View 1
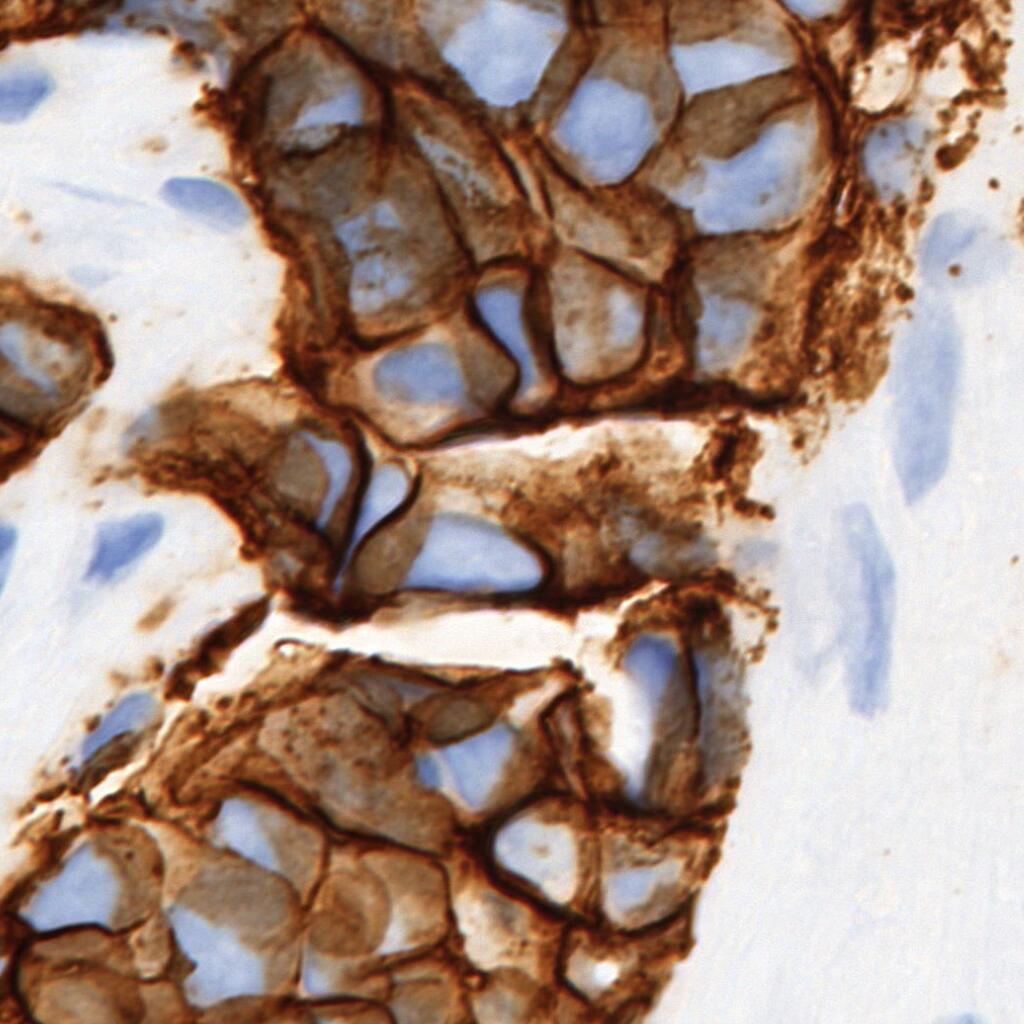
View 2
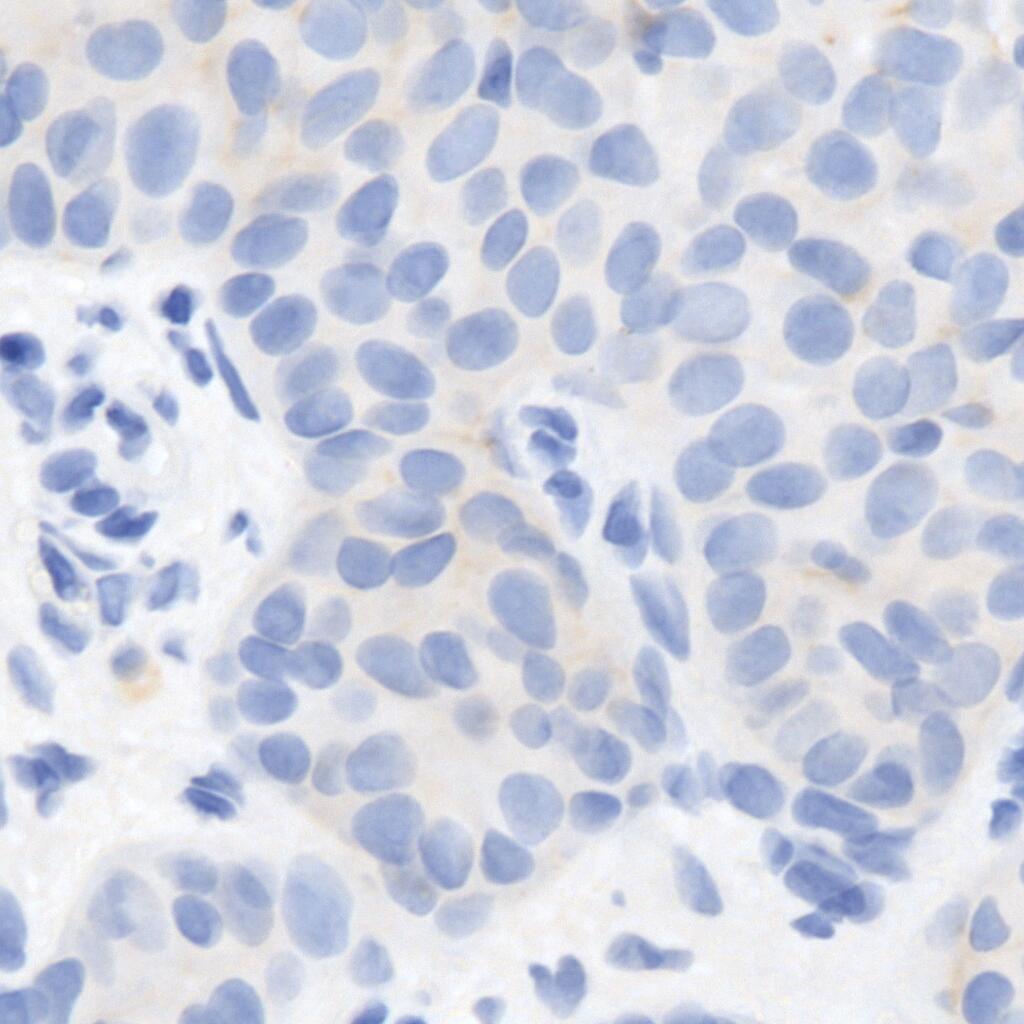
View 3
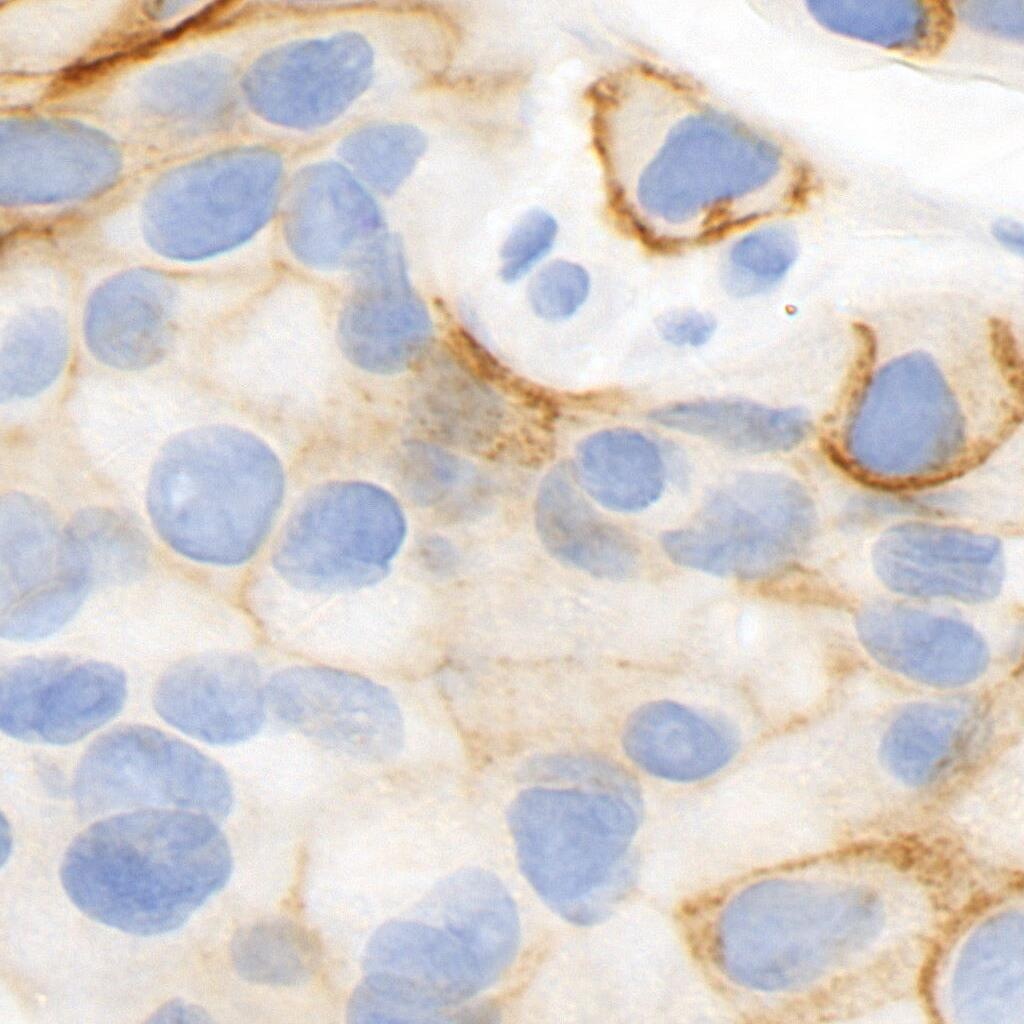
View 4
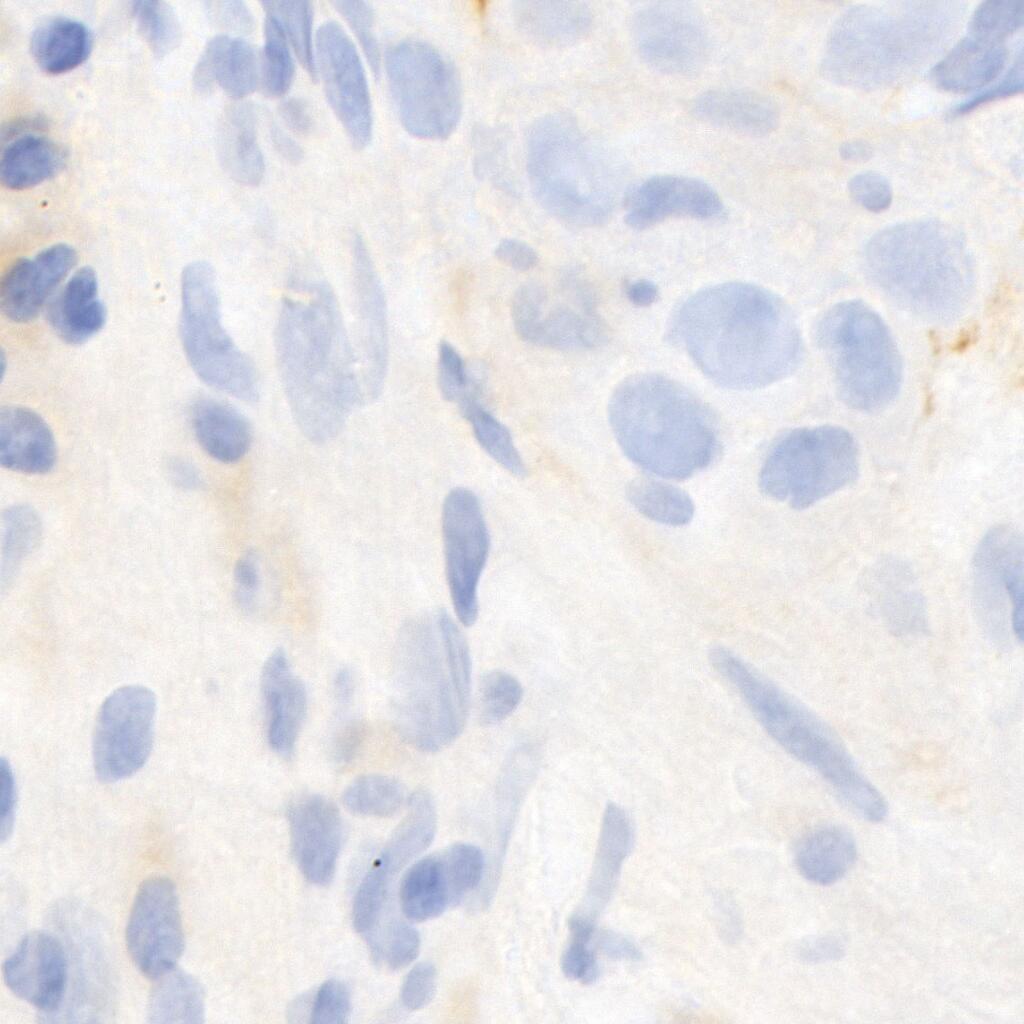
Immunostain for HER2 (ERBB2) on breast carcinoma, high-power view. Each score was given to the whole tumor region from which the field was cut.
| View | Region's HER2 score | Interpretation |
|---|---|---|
| 1 | 3+ | positive |
| 2 | 0 | negative |
| 3 | 2+ | equivocal |
| 4 | 0 | negative |